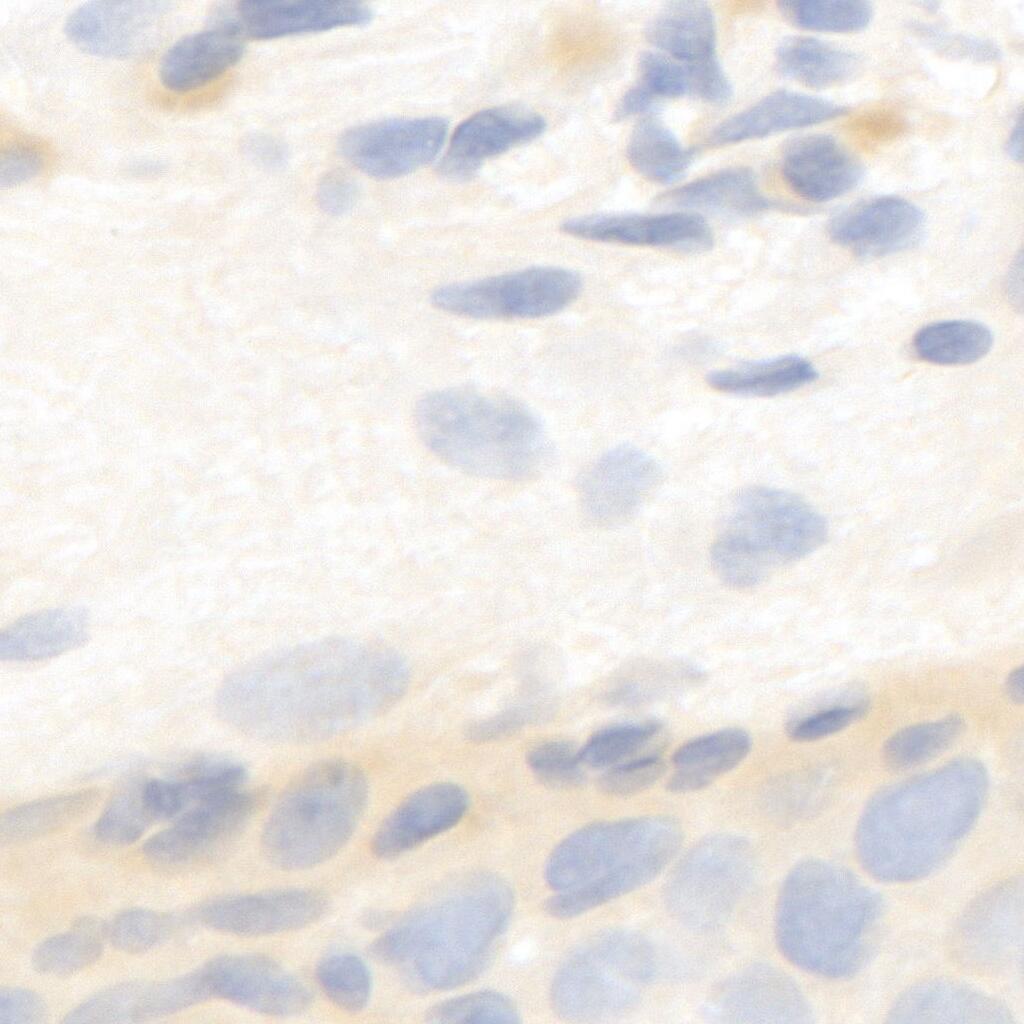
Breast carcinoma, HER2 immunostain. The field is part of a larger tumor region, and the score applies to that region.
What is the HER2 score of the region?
The region scores 1+, which is negative.